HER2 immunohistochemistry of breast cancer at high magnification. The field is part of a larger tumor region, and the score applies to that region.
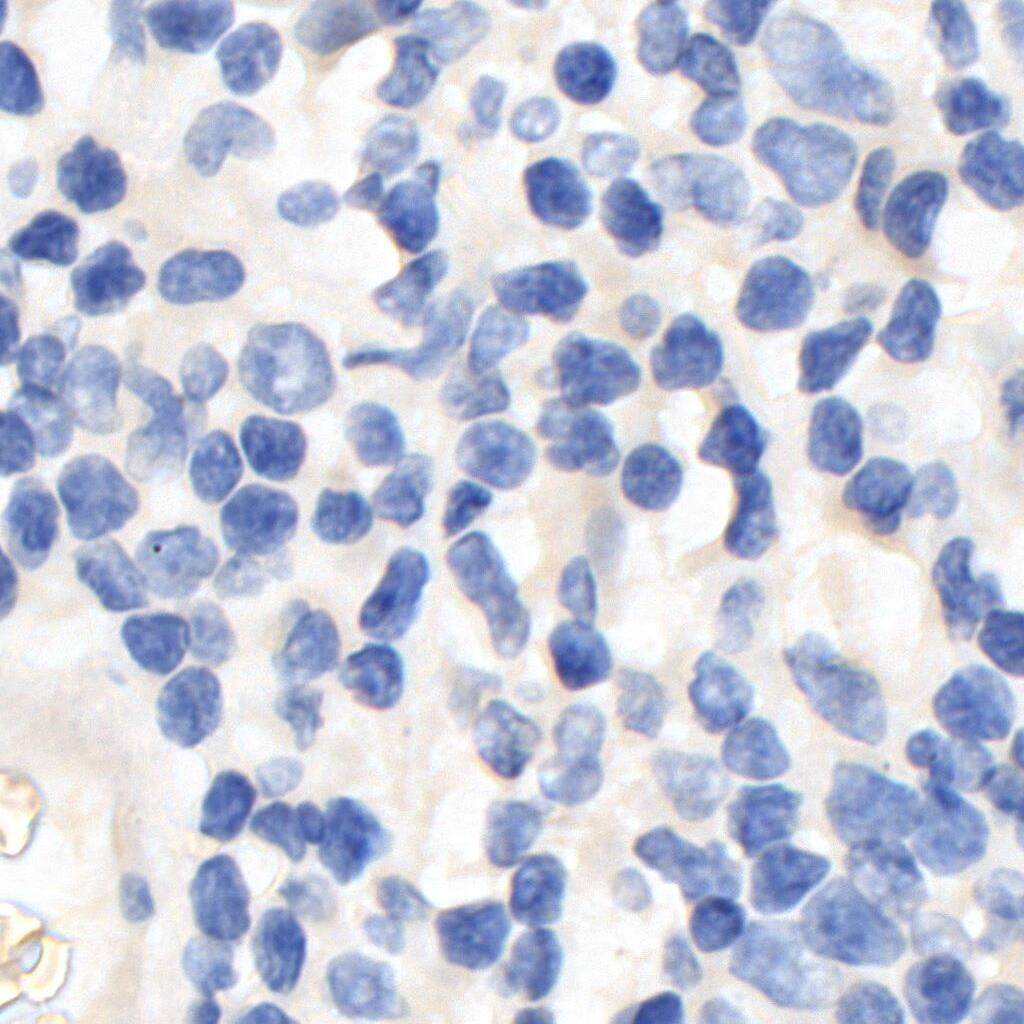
Region's HER2 IHC score: 0
Interpretation: negative